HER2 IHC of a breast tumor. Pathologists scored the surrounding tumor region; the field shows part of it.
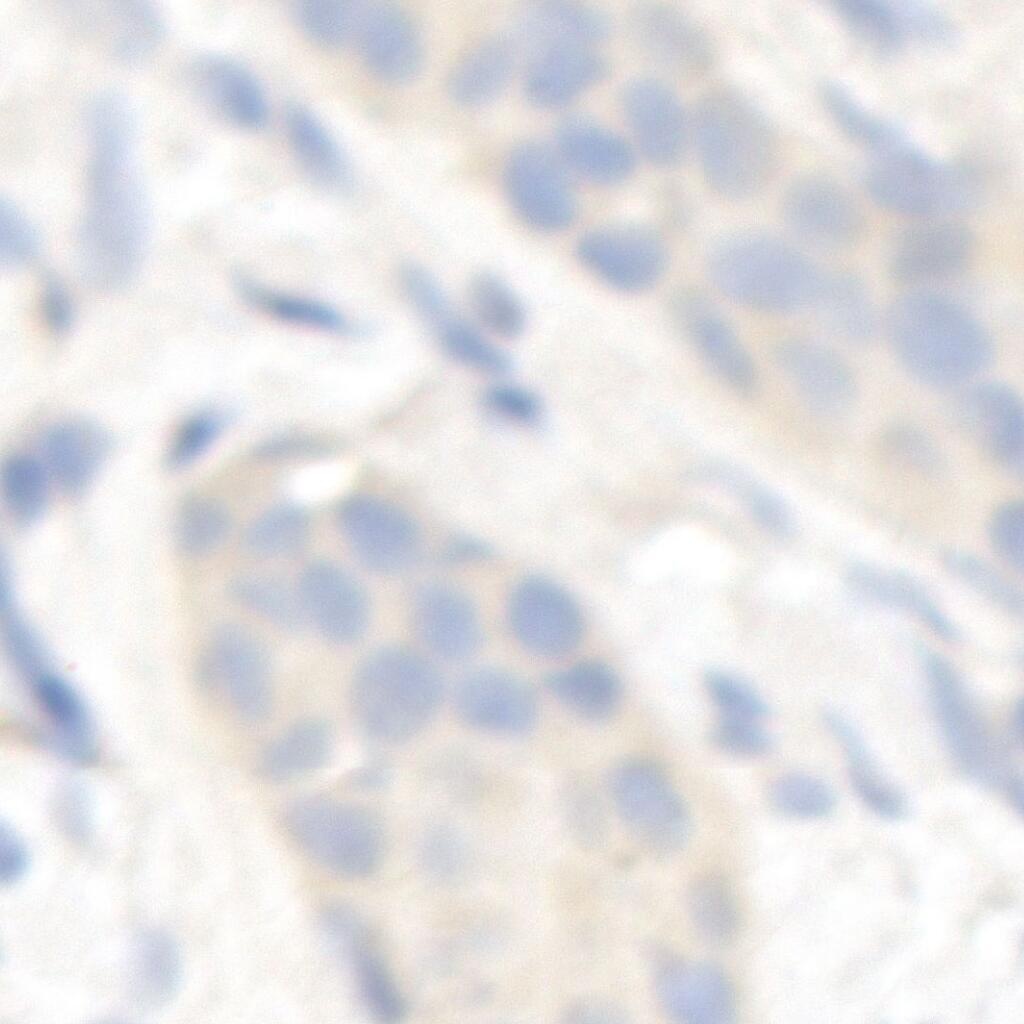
The region scores 0, which is negative.